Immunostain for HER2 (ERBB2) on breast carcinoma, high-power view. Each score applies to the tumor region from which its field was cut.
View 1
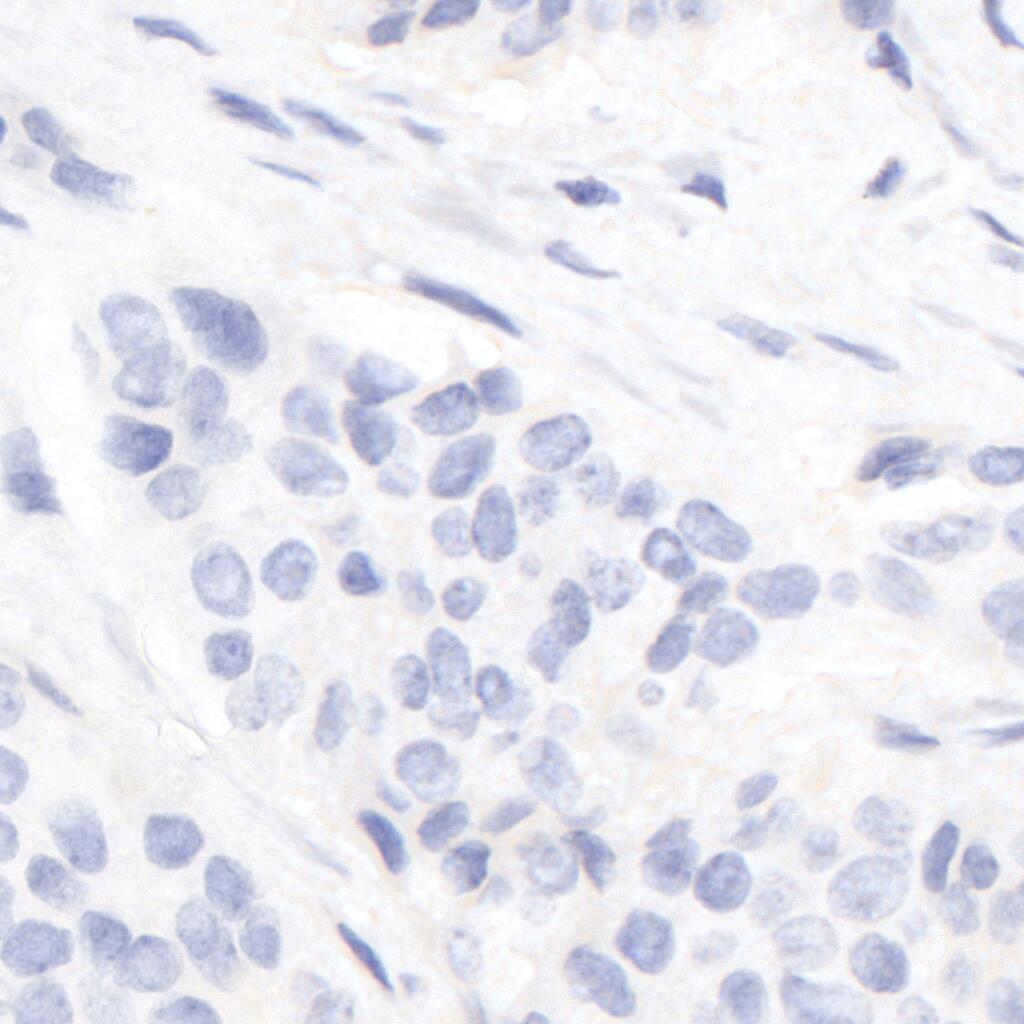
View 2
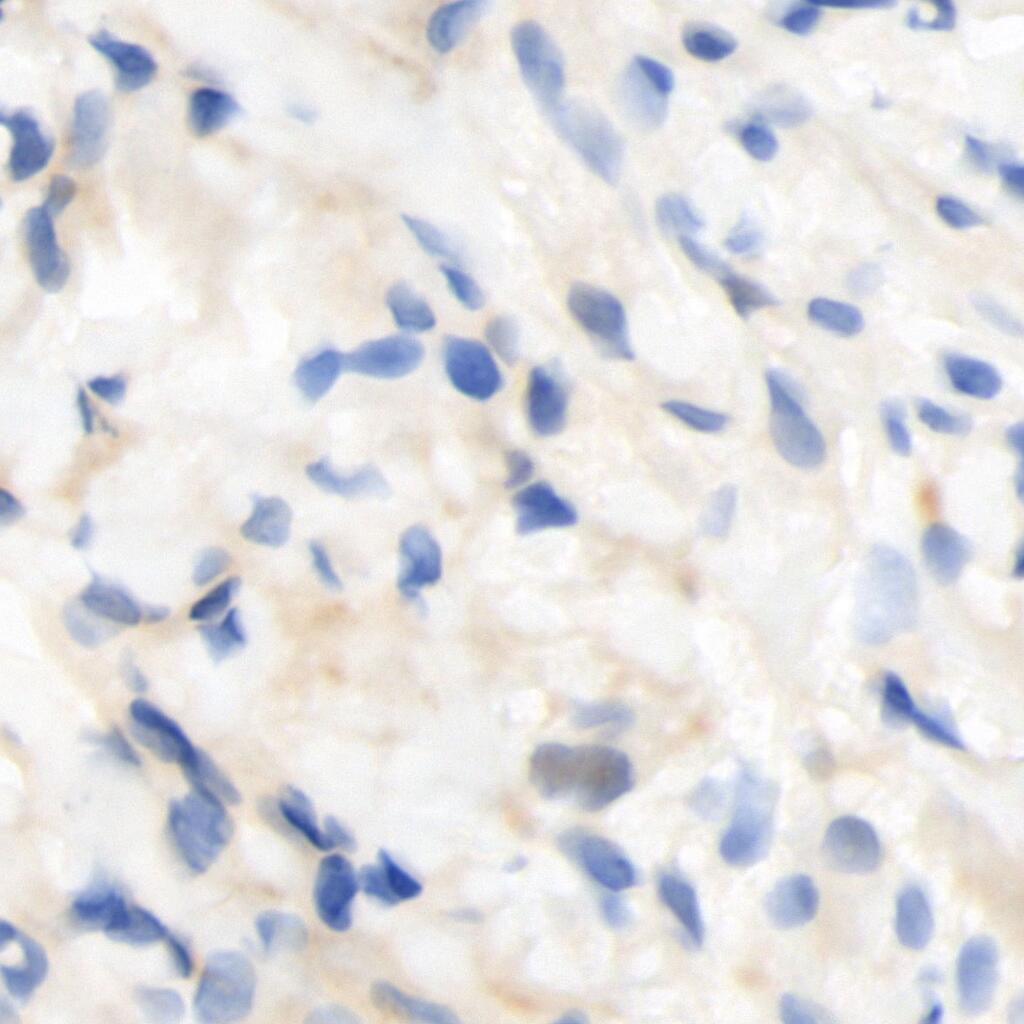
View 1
IHC score of the tumor region: 0, negative.
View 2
The region scores 0, which is negative.